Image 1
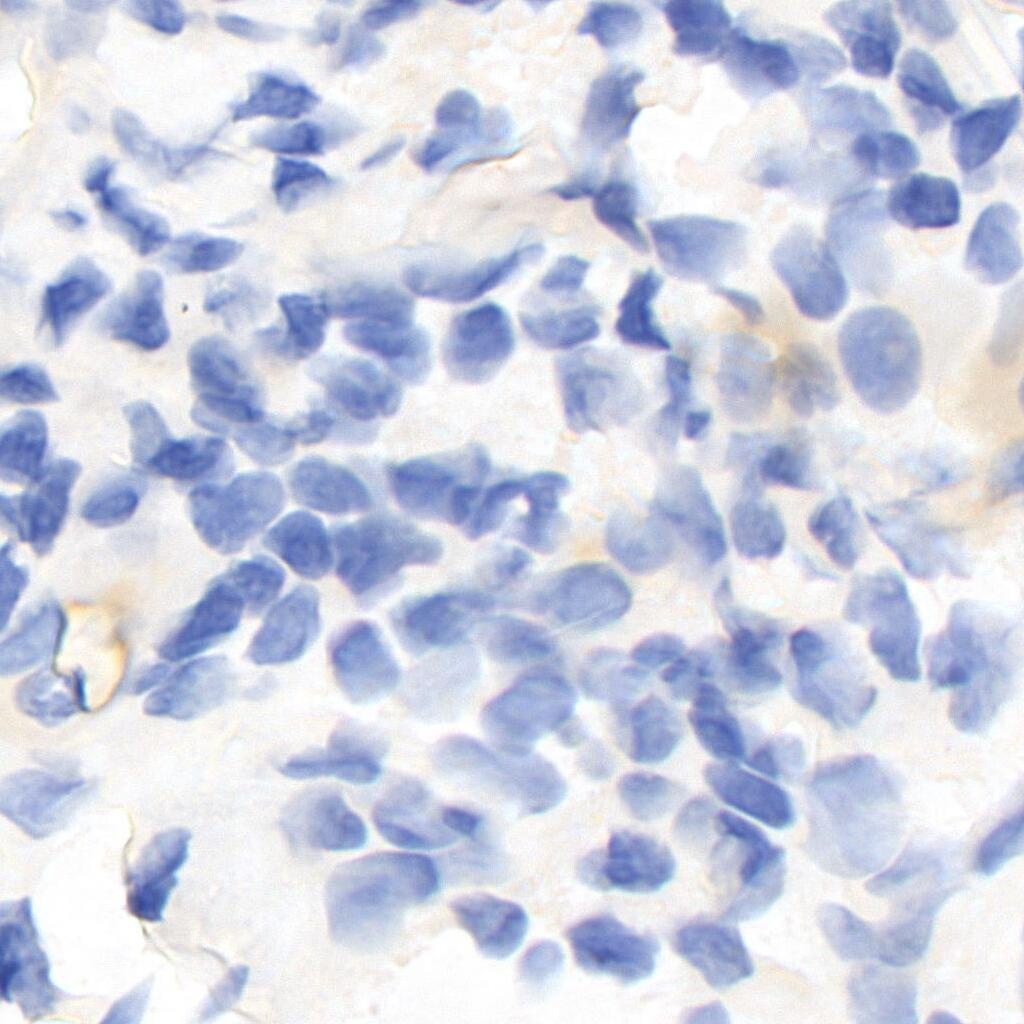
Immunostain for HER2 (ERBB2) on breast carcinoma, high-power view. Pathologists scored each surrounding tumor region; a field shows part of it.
The region is negative for HER2 by immunohistochemistry (score 0). One field does not decide a patient's score, which is read over all tumor cells in the specimen.
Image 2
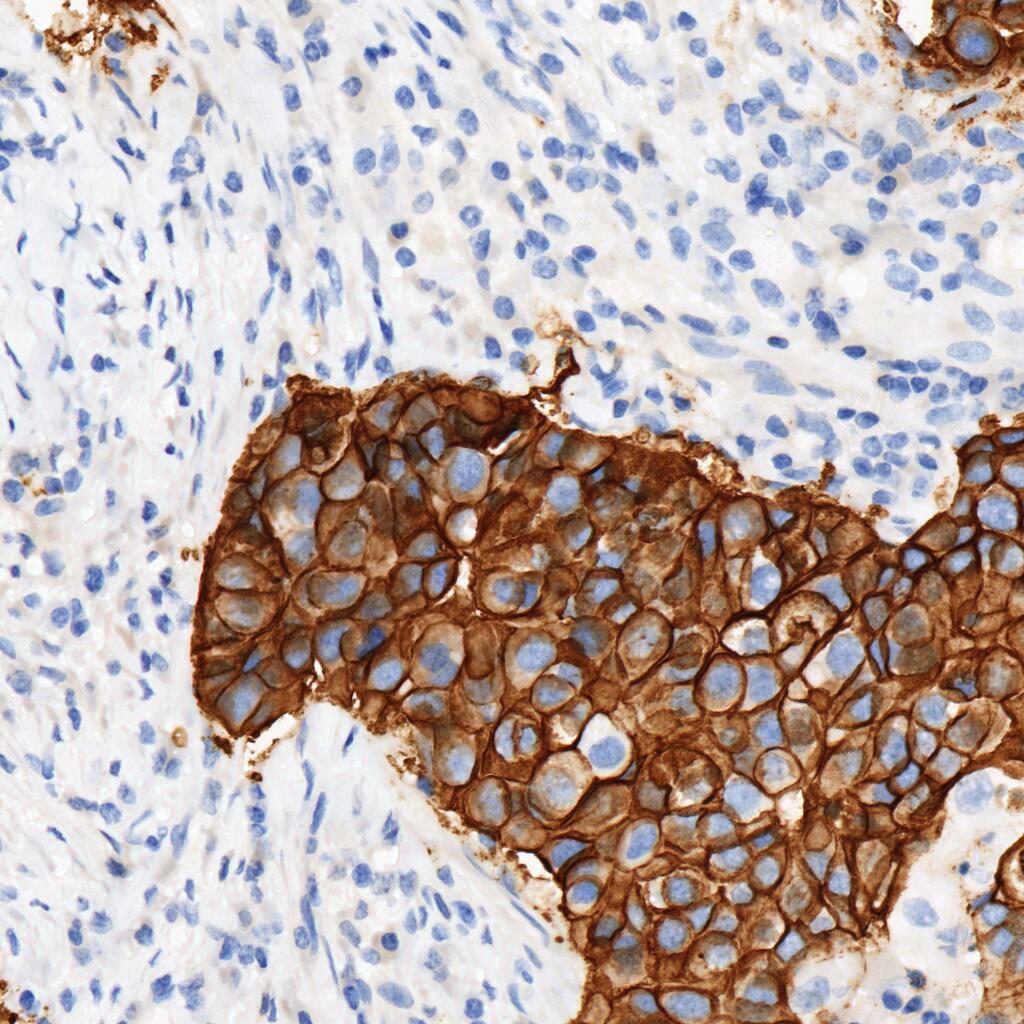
Region's HER2 IHC score: 3+, positive.